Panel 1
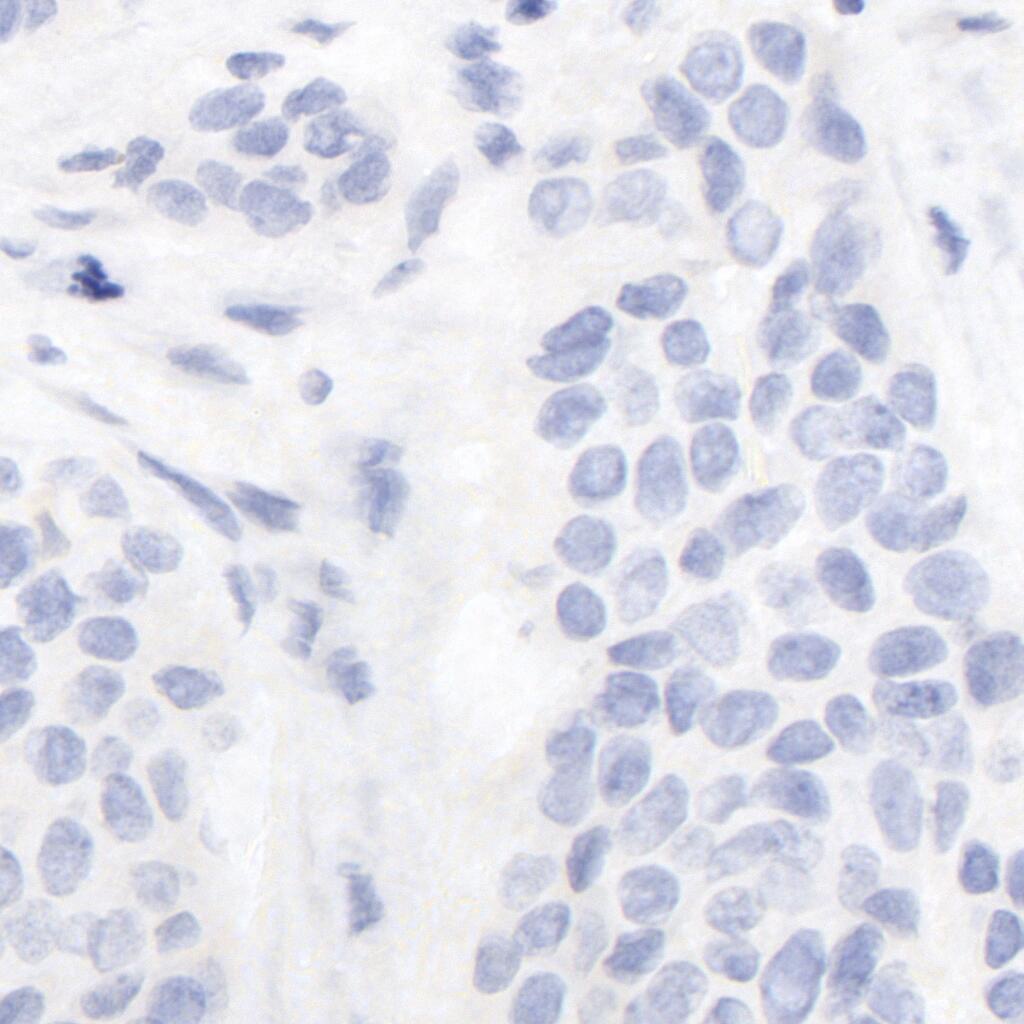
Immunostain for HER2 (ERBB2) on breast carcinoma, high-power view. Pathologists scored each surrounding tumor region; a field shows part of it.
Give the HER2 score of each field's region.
The region scores 0, which is negative.
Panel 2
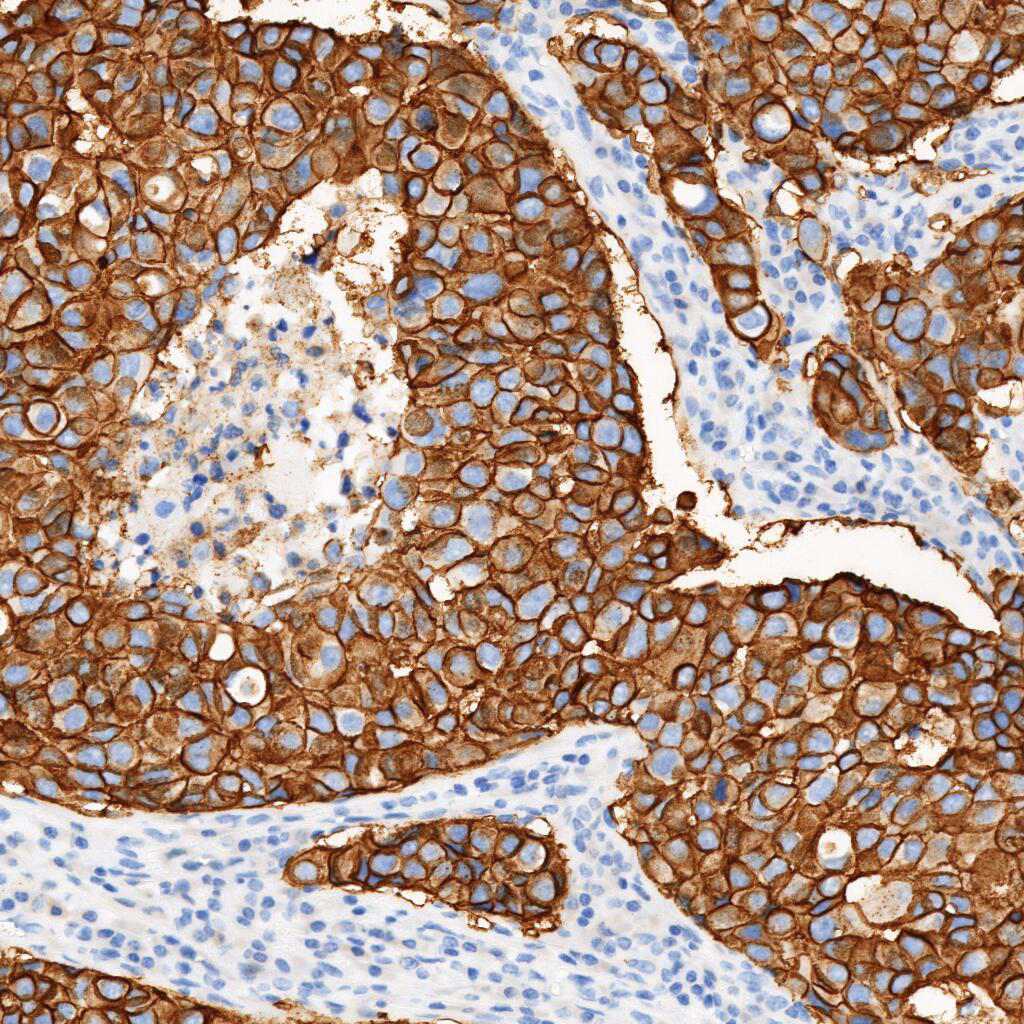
Region's HER2 IHC score: 3+, positive.